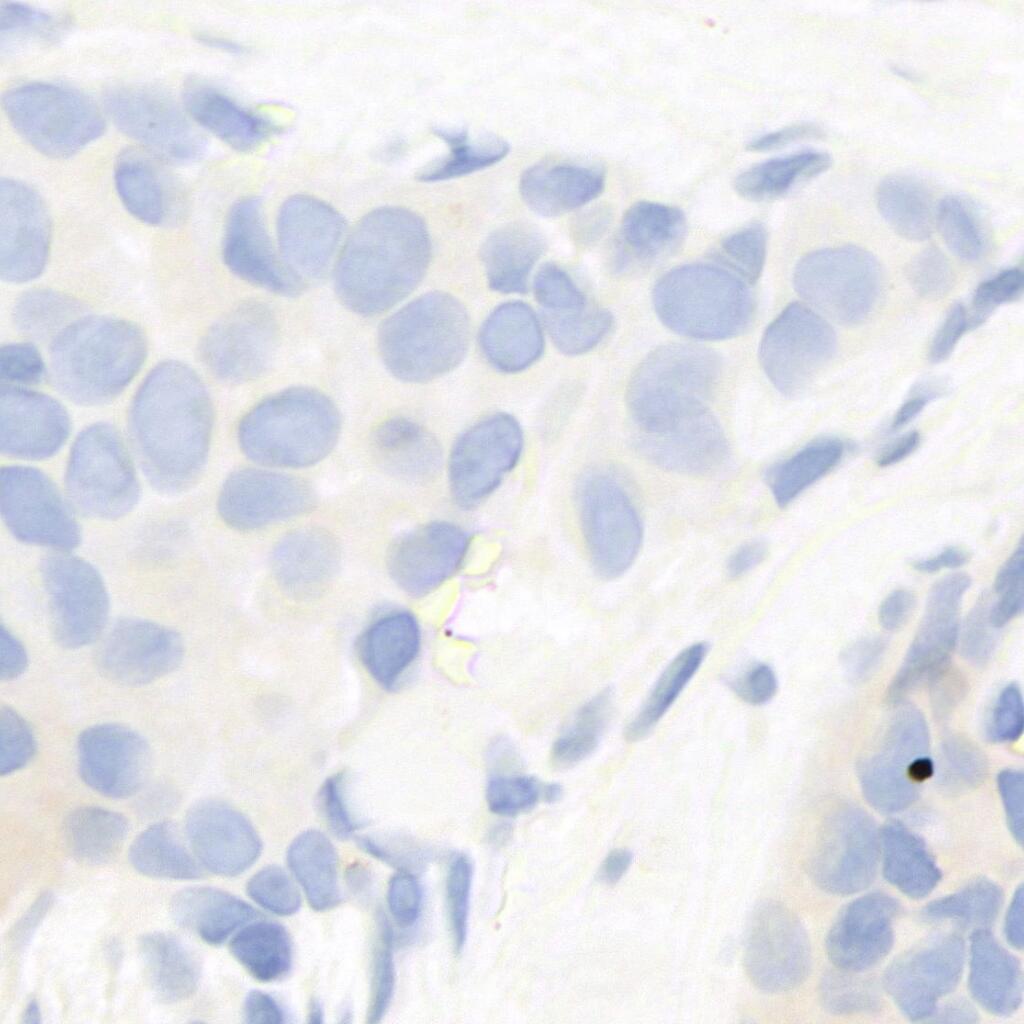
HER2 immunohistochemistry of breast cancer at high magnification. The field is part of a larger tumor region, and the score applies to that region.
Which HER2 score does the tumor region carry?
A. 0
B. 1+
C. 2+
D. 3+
A. 0